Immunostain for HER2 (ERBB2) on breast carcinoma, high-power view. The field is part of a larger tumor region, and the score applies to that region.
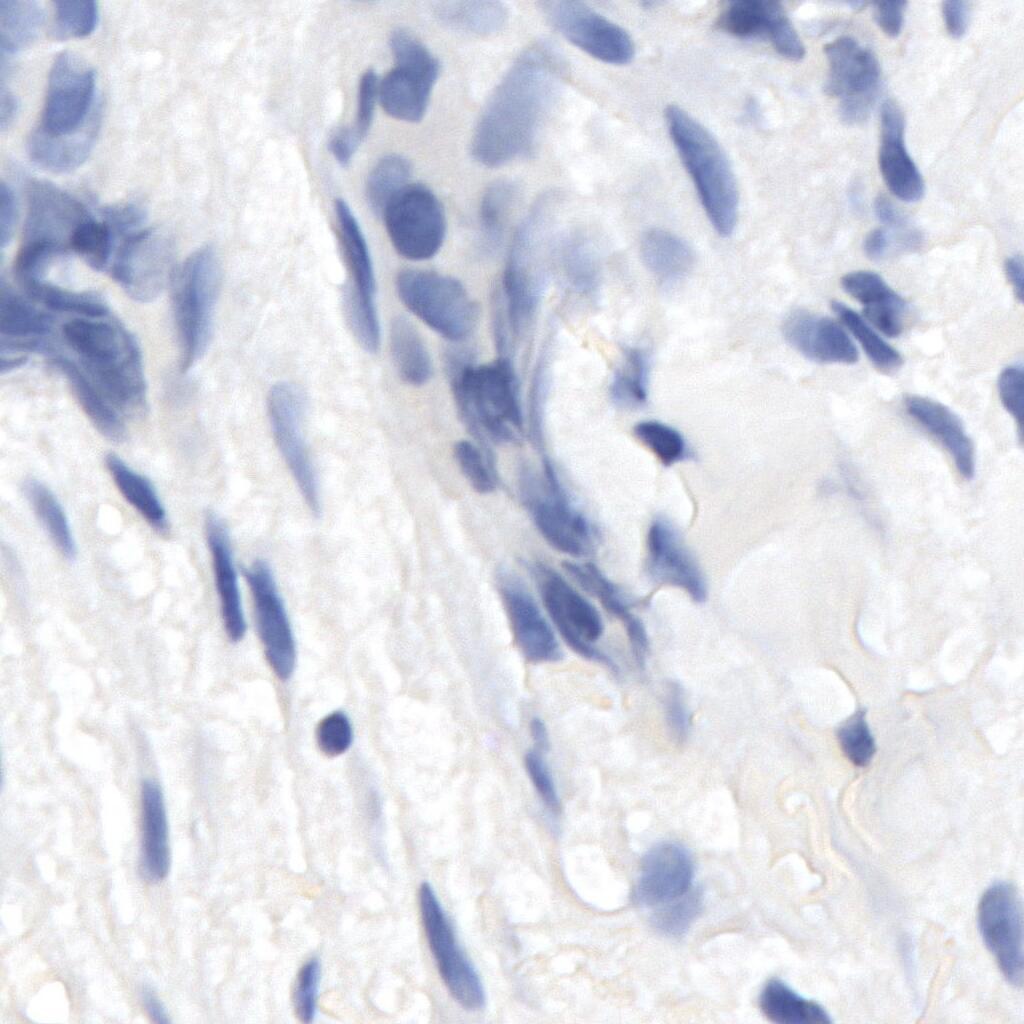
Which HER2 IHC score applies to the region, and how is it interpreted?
The region scores 0, which is negative.